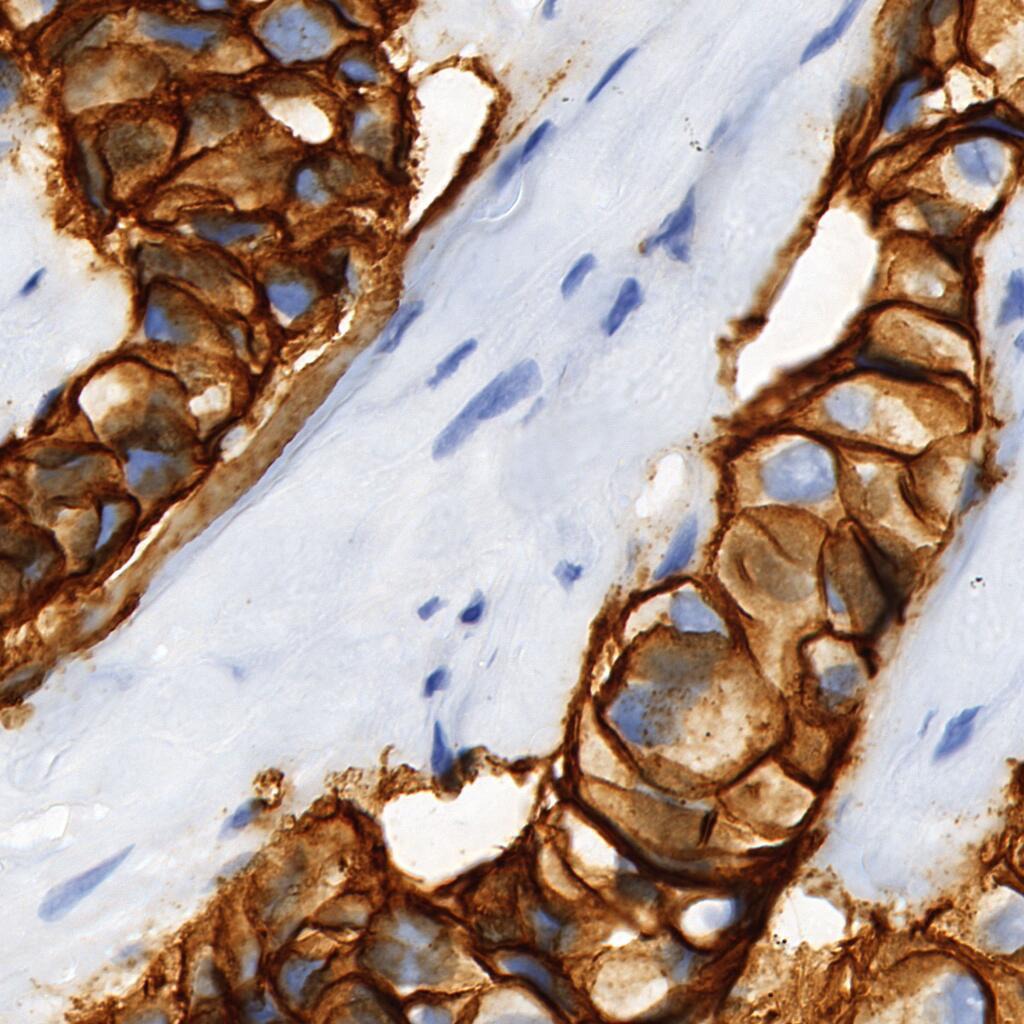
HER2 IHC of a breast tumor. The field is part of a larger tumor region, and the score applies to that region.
The region scores 3+, a score defined as strong, complete circumferential membrane staining in more than 10% of tumor cells. The result is positive.